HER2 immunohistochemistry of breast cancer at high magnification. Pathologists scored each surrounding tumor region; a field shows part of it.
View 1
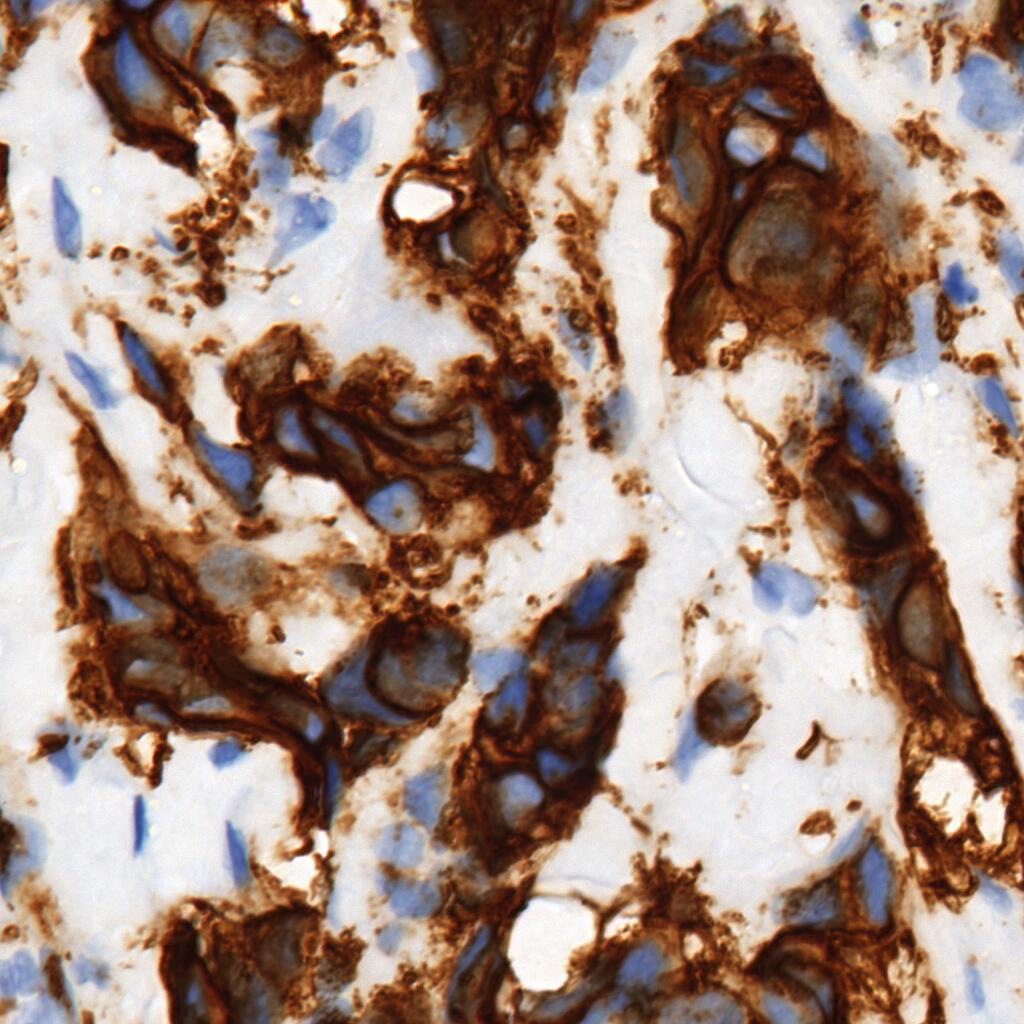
{"region_her2_score": "3+", "interpretation": "positive"}
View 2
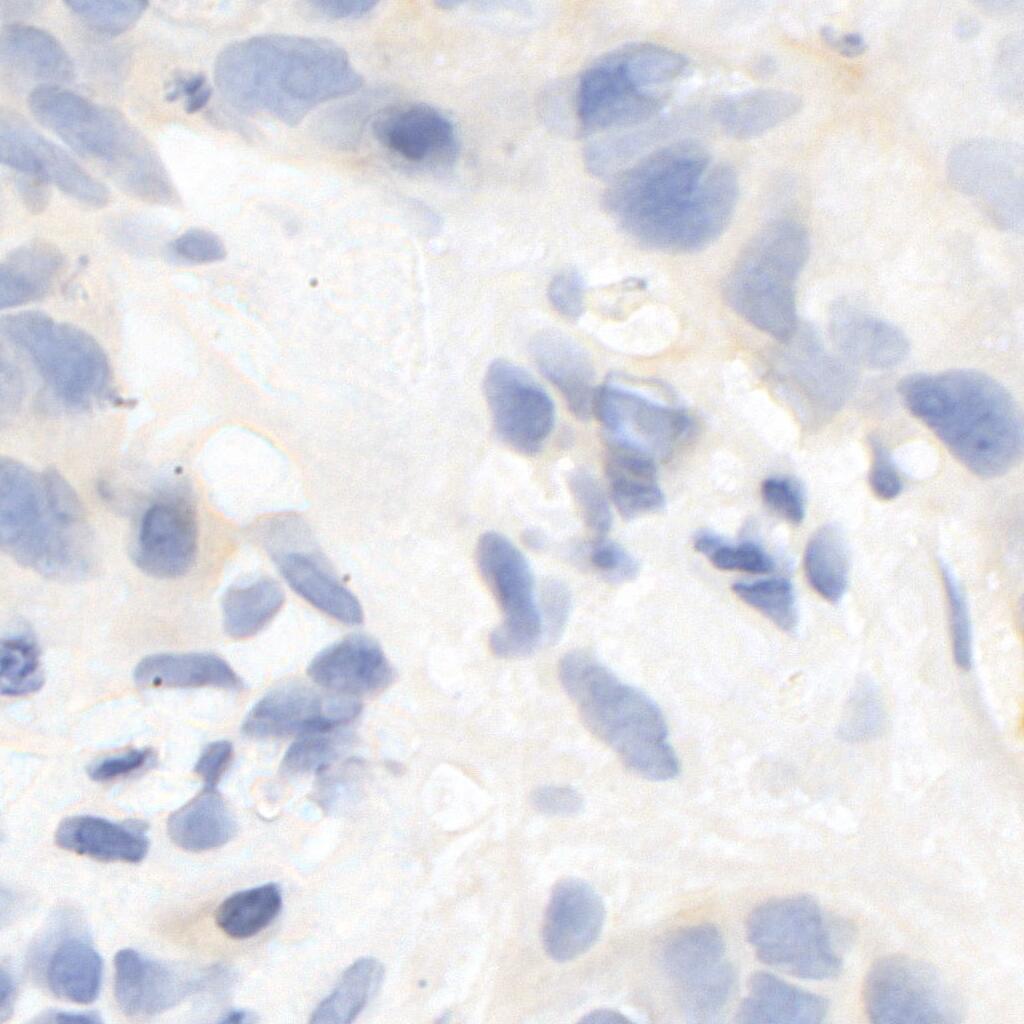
{"region_her2_score": "0", "interpretation": "negative"}
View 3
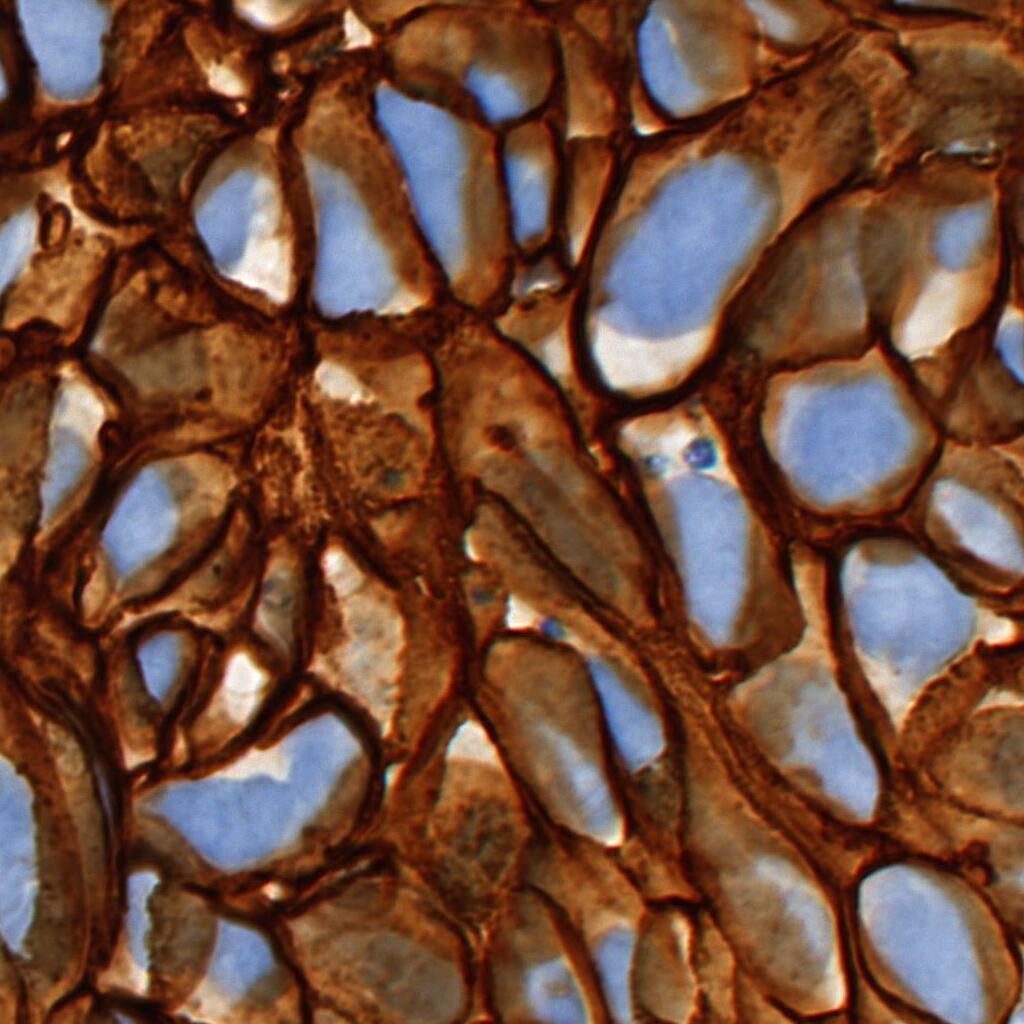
{"region_her2_score": "3+", "interpretation": "positive"}